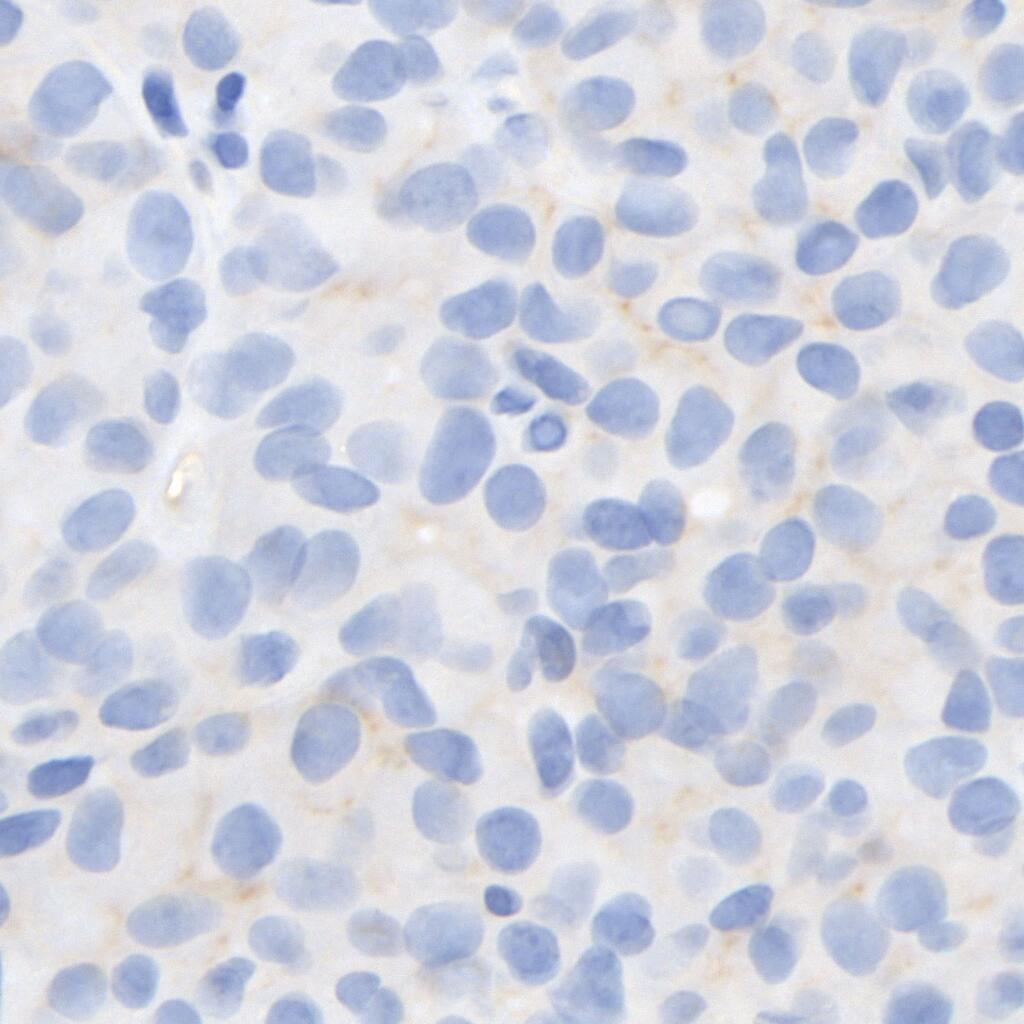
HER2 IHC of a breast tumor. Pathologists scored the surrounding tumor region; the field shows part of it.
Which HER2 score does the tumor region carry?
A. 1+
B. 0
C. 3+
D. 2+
B. 0